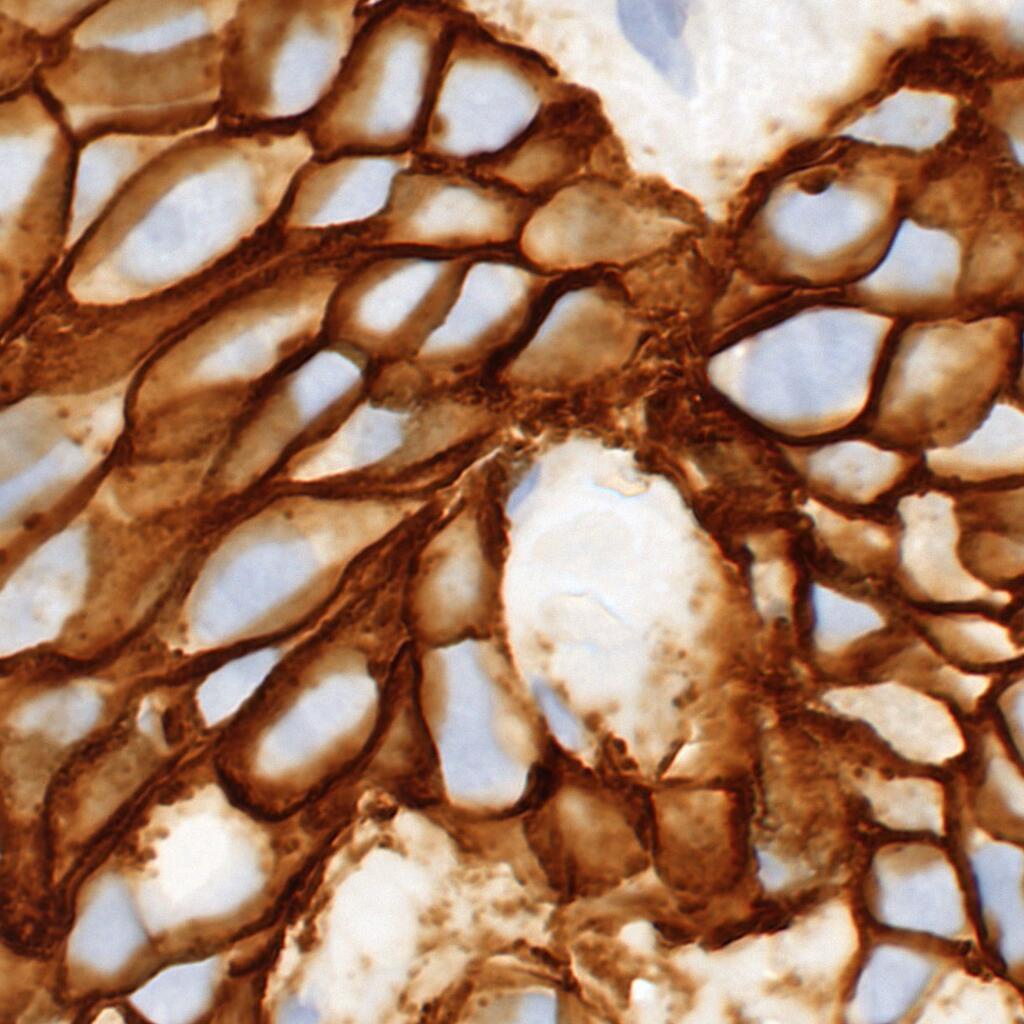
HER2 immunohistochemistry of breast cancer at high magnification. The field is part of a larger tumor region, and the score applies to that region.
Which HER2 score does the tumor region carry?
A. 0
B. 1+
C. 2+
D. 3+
D. 3+